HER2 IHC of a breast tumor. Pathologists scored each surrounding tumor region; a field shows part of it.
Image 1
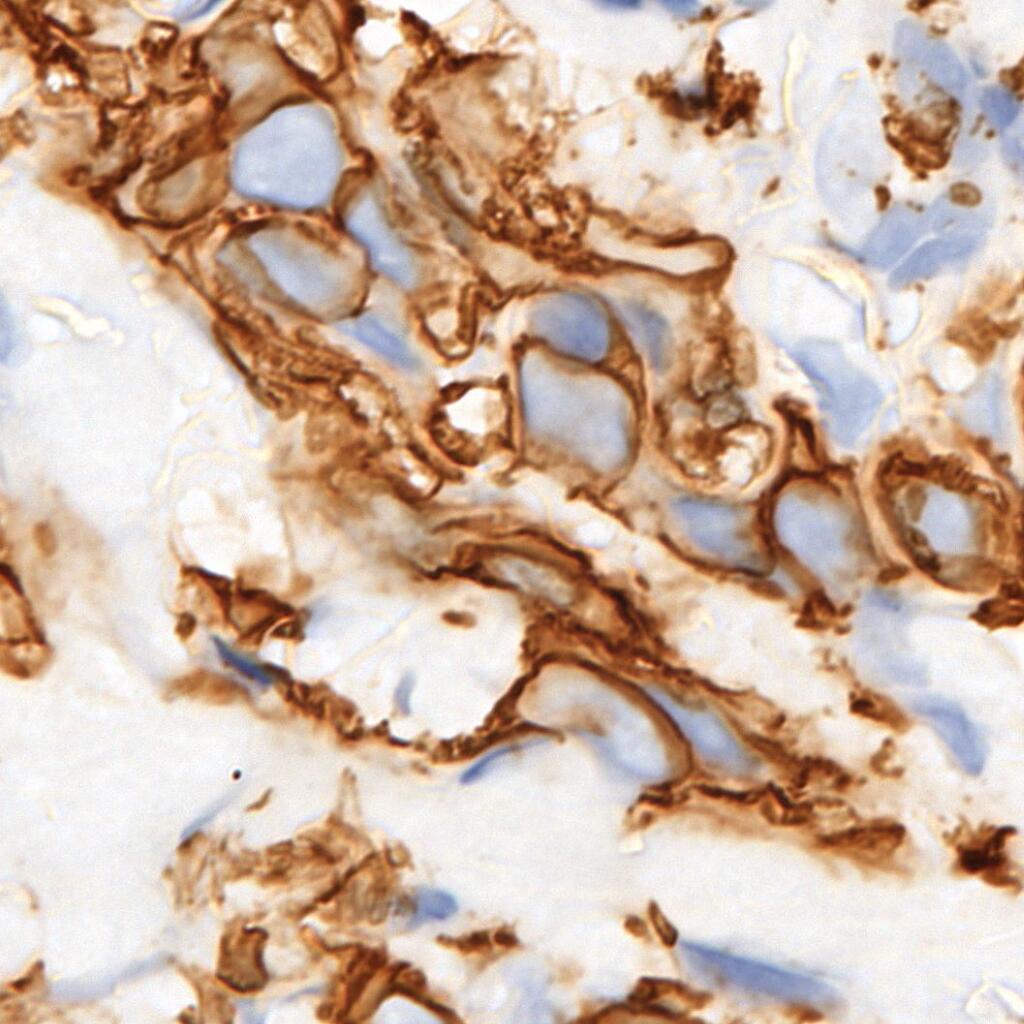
{"region_her2_score": "3+", "interpretation": "positive"}
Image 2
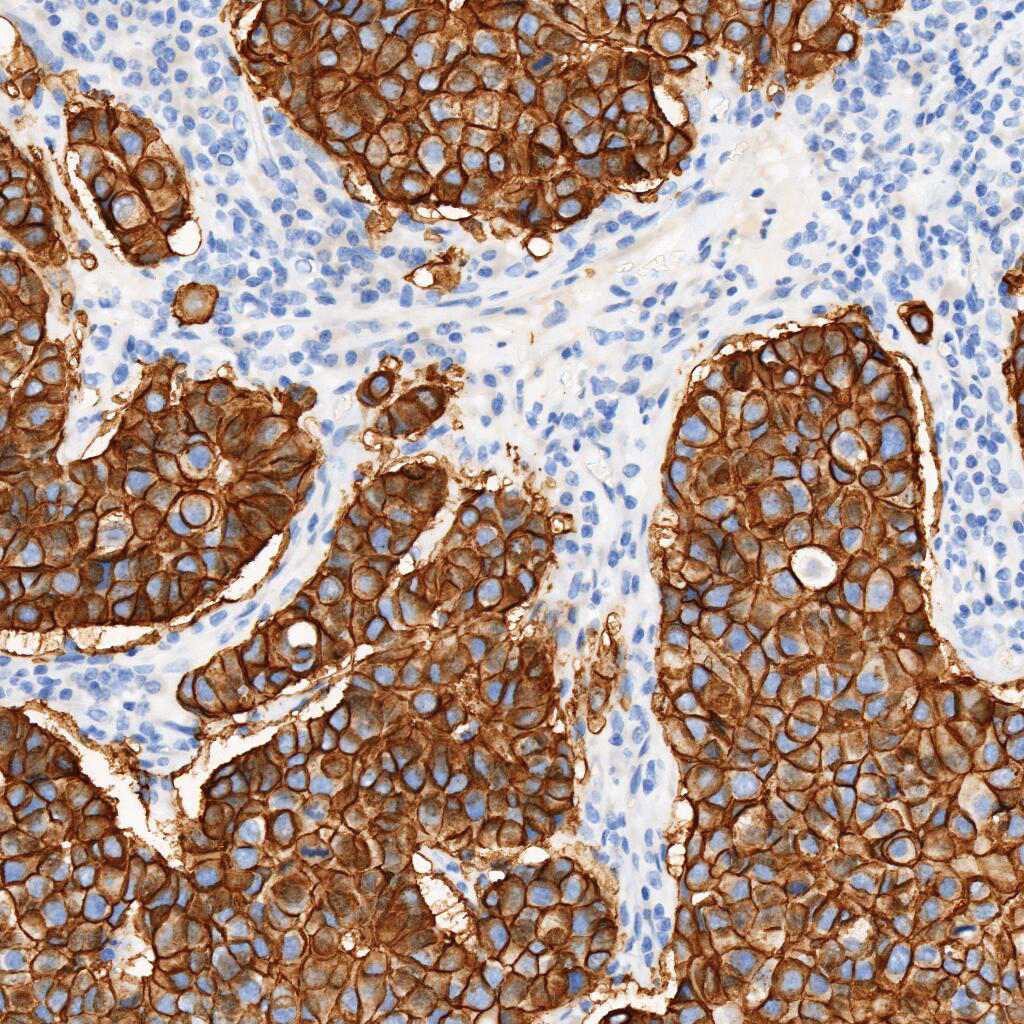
{"region_her2_score": "3+", "interpretation": "positive"}
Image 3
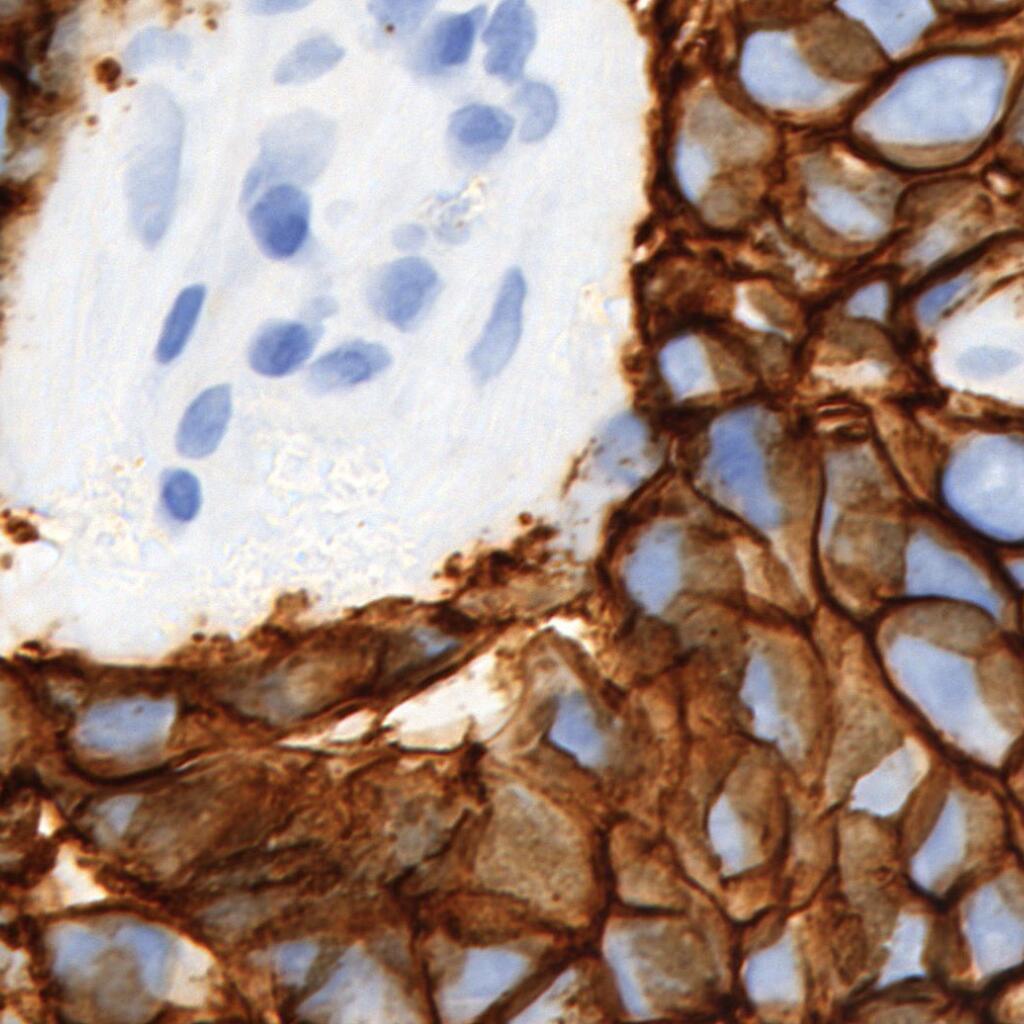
{"region_her2_ihc_score": "3+", "interpretation": "positive"}
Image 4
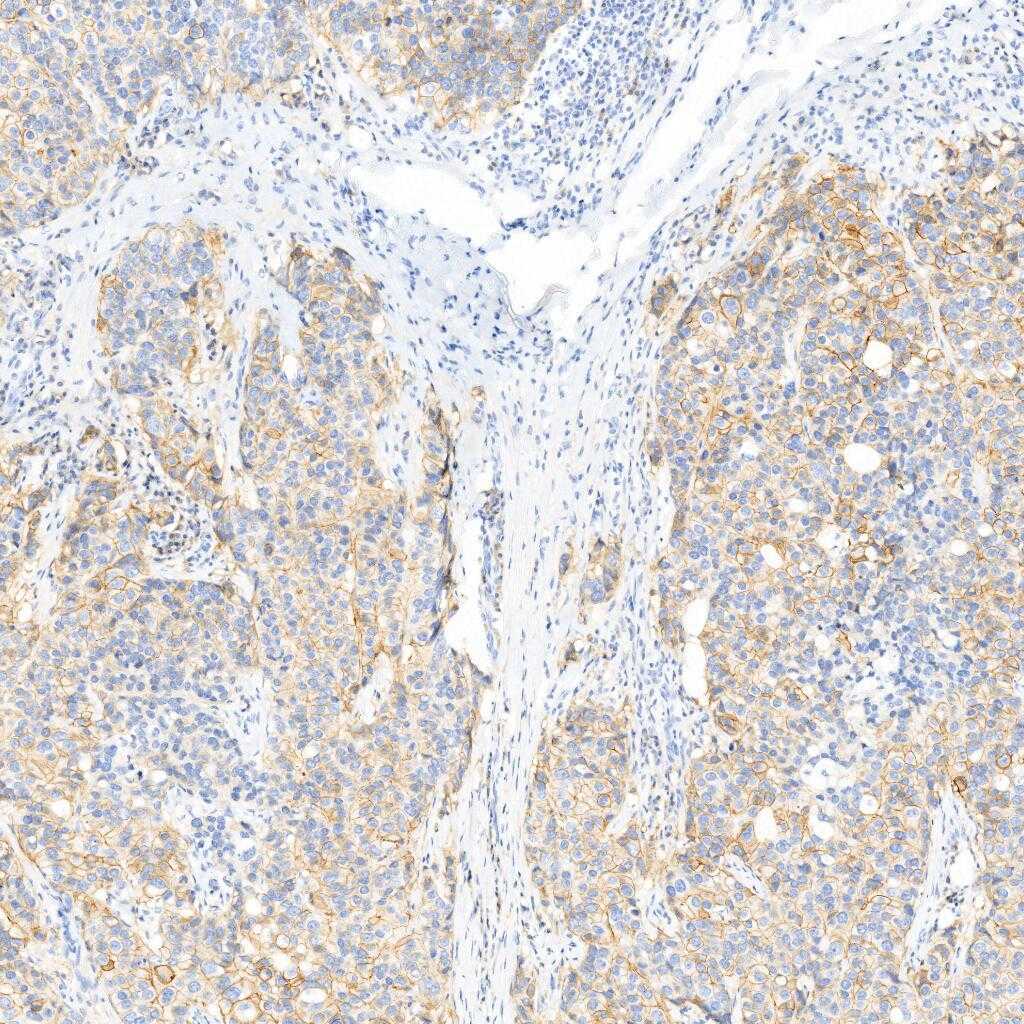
{"region_her2_score": "2+", "interpretation": "equivocal"}